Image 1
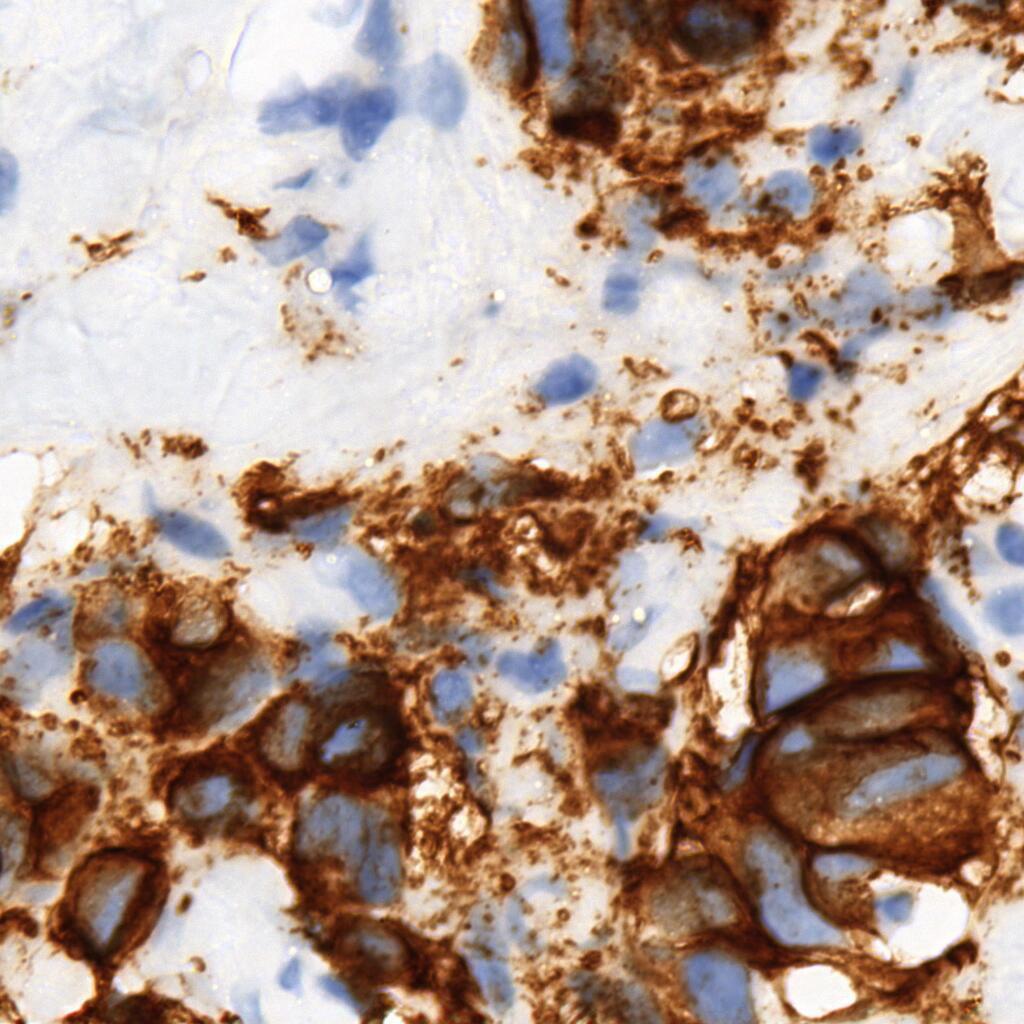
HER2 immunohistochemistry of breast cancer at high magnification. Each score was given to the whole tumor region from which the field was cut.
{"region_her2_score": "3+", "interpretation": "positive"}
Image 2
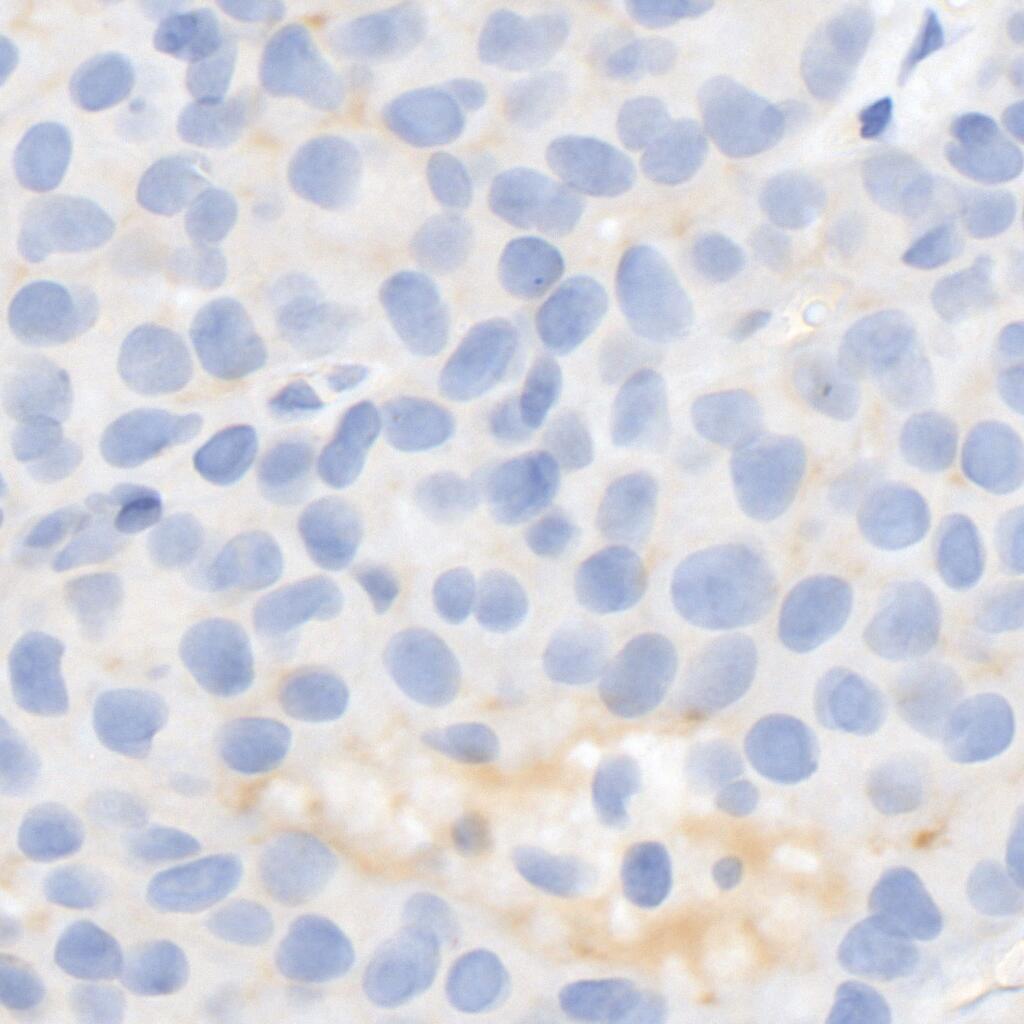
{"region_her2_ihc_score": "0", "interpretation": "negative"}
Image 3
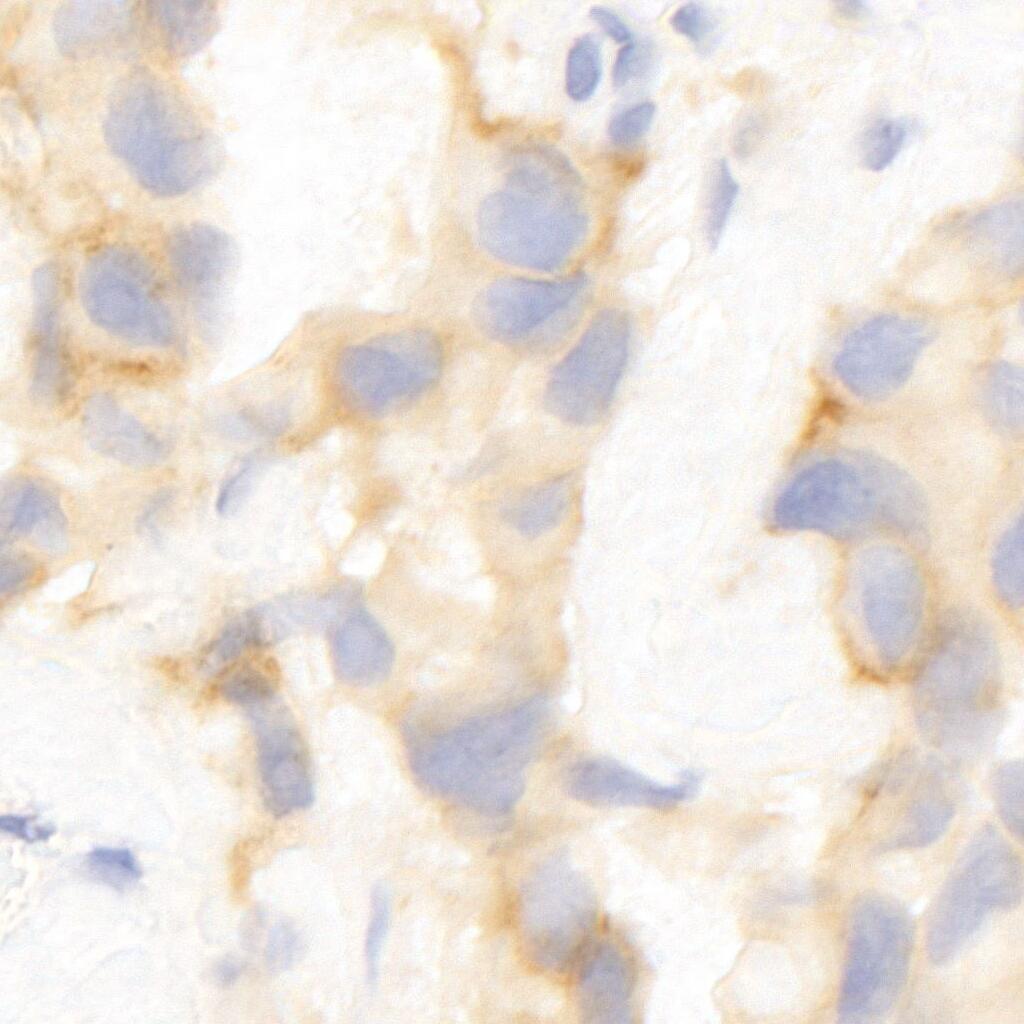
{"region_her2_score": "1+", "interpretation": "negative"}